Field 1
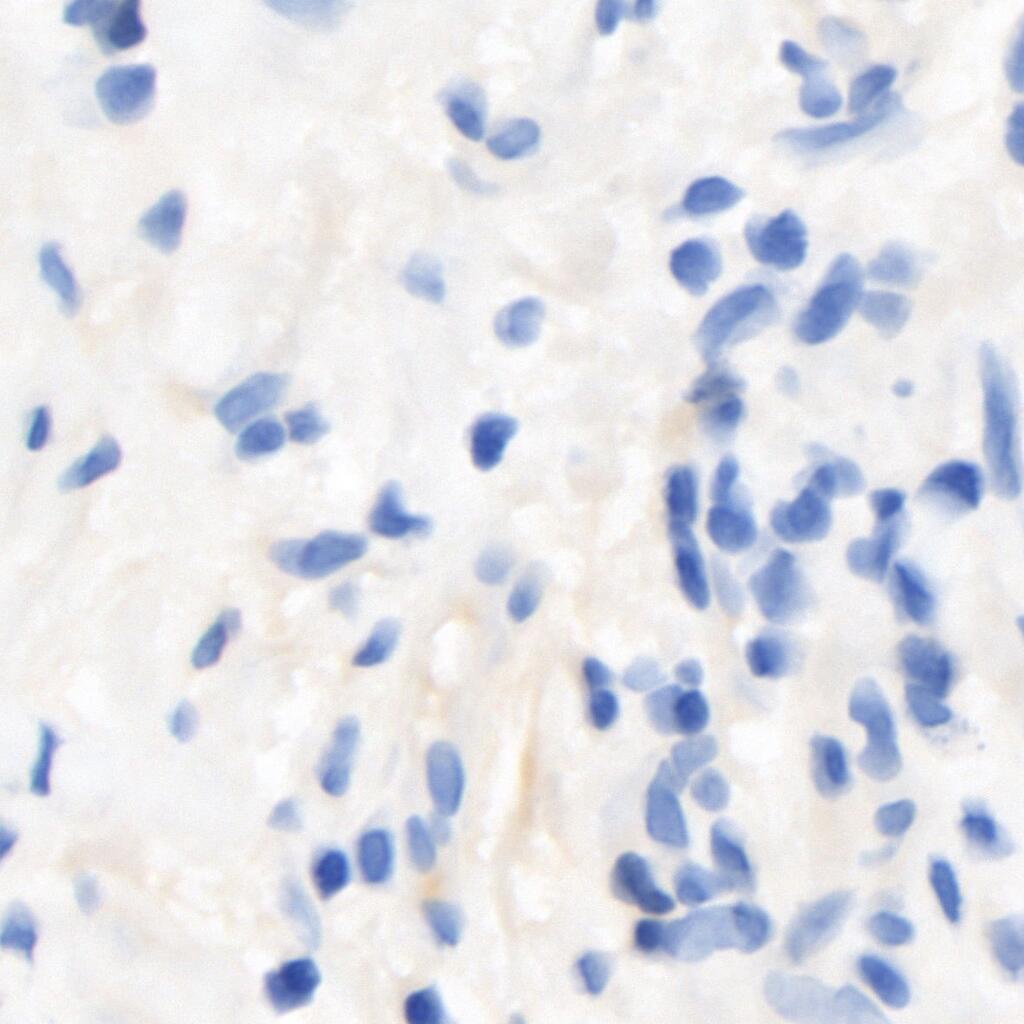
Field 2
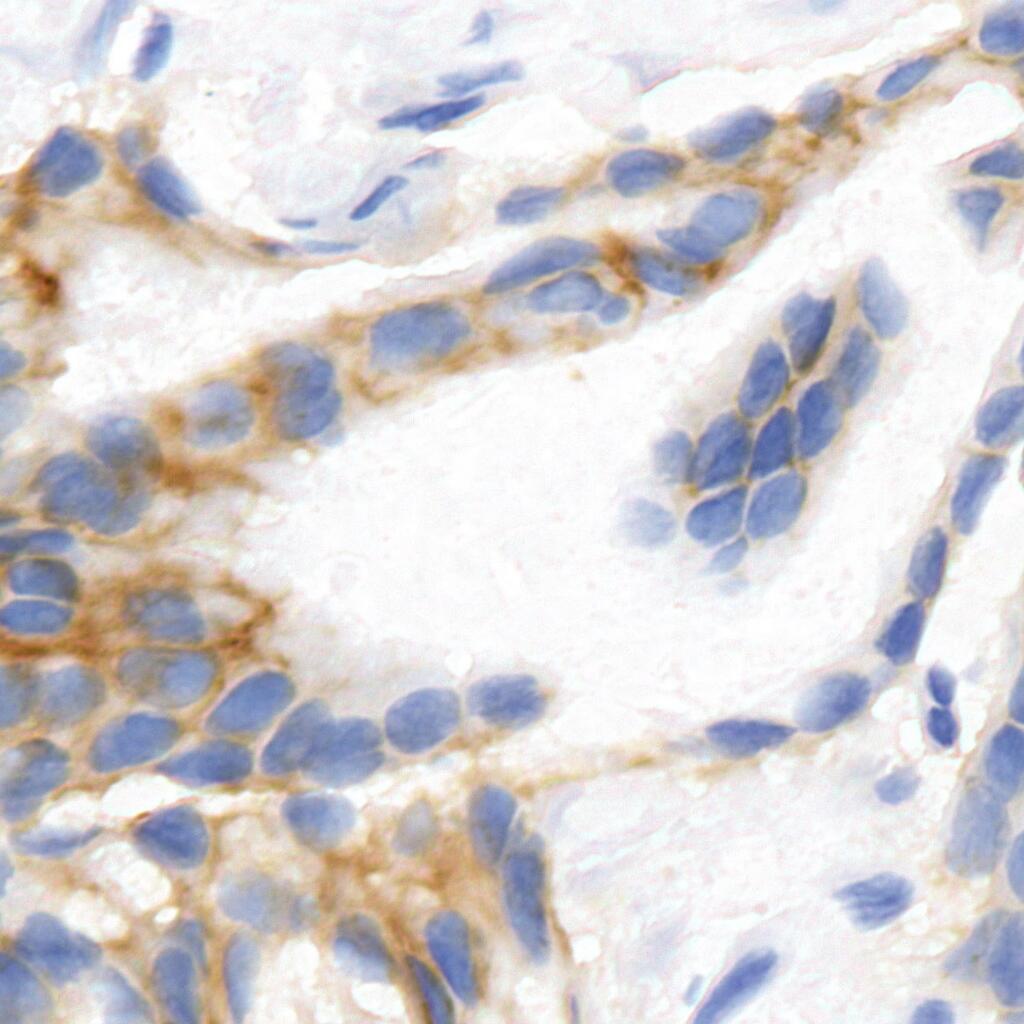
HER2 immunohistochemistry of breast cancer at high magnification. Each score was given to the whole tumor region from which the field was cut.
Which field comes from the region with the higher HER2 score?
The region of Field 2 (1+) scores higher than the region of Field 1 (0).
Field 1: negative.
Field 2: negative.